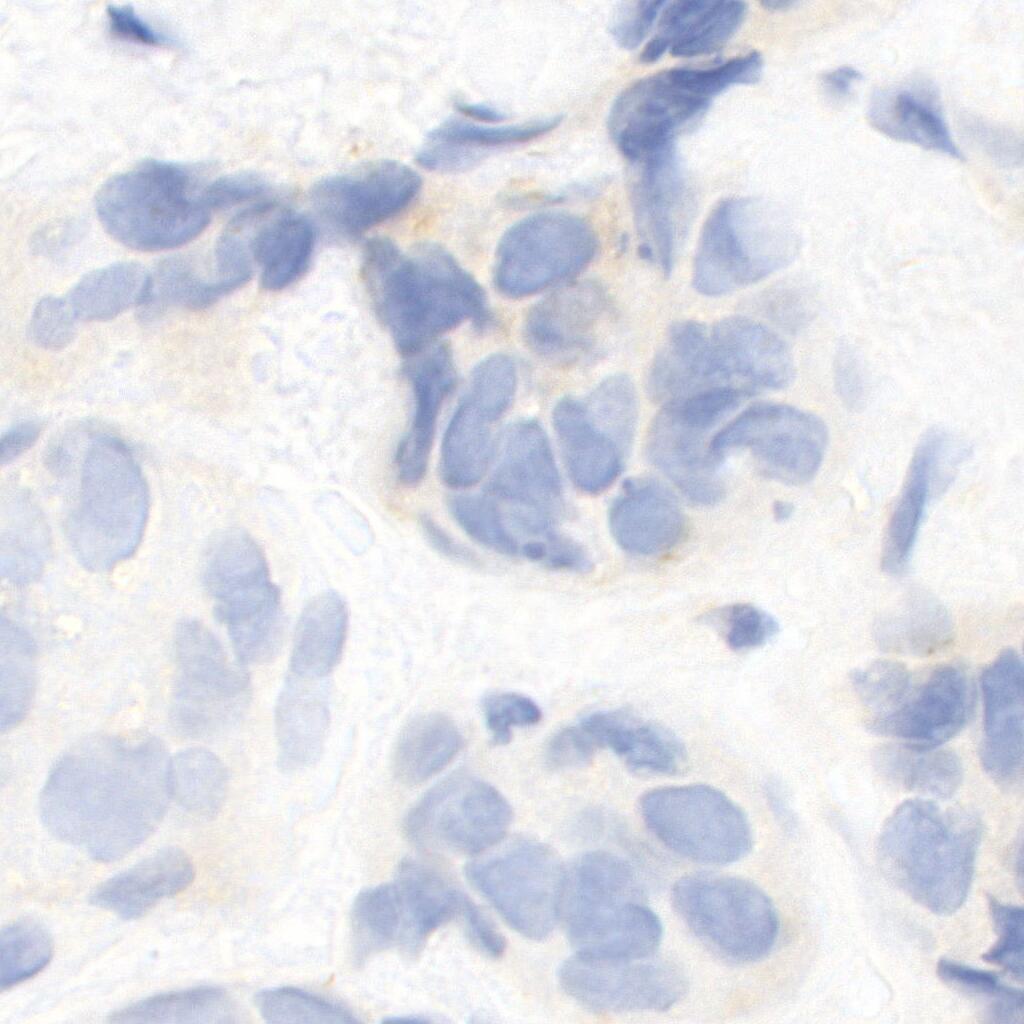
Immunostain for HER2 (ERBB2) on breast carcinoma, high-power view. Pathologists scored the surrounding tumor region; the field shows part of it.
The region scores 0, which is negative.